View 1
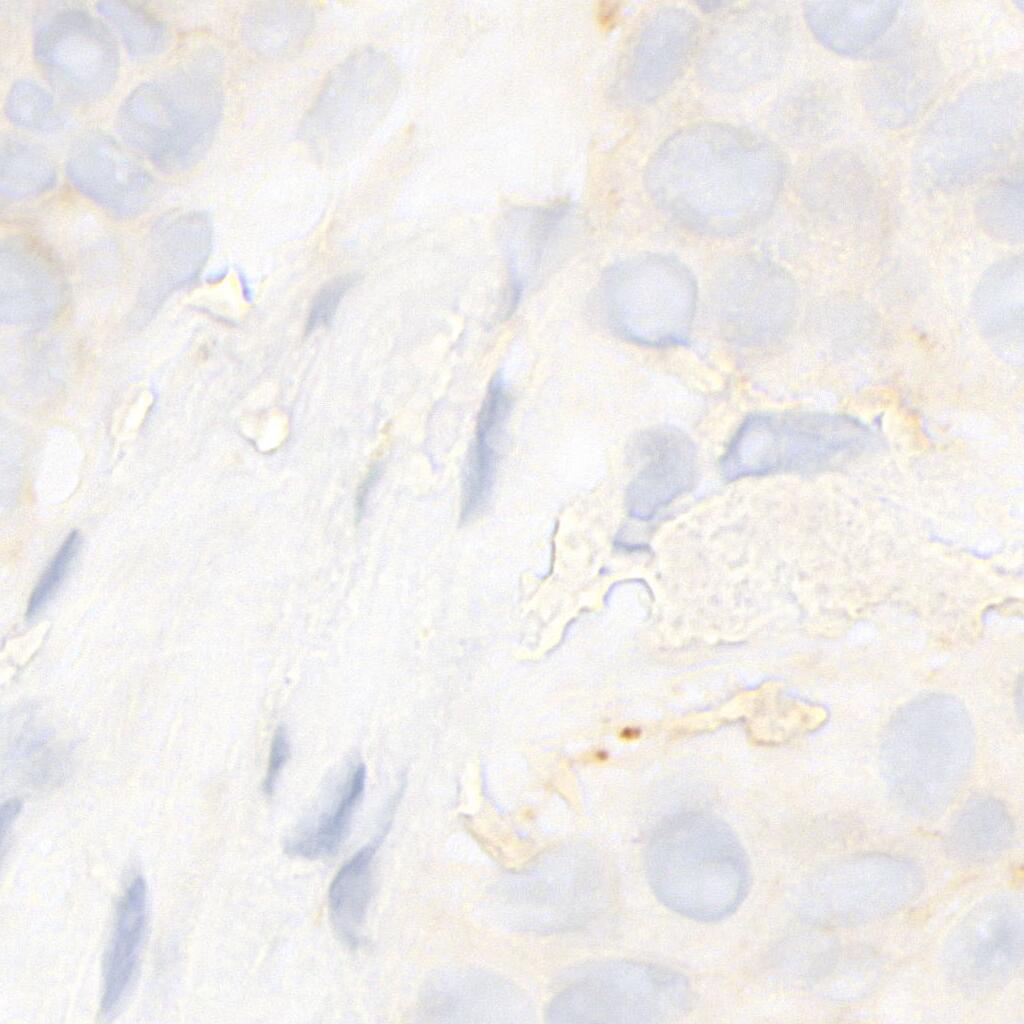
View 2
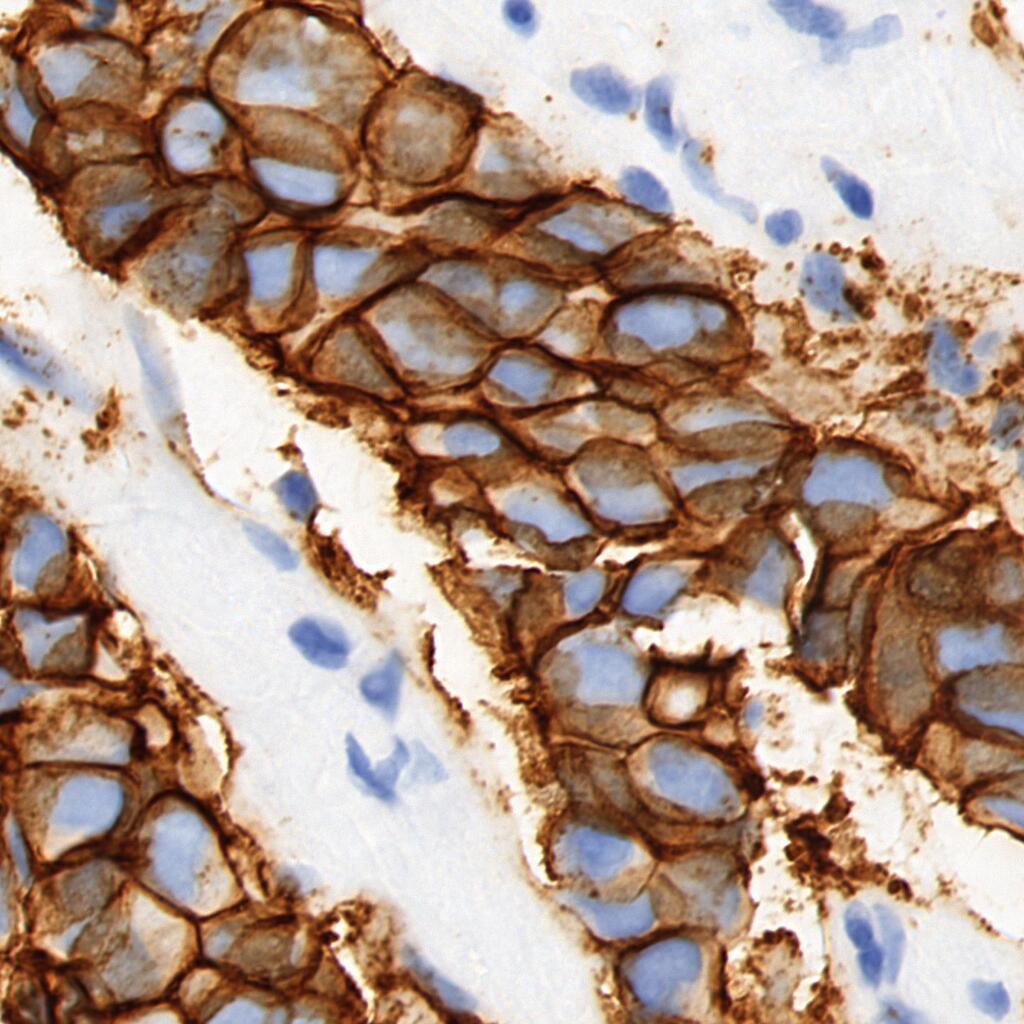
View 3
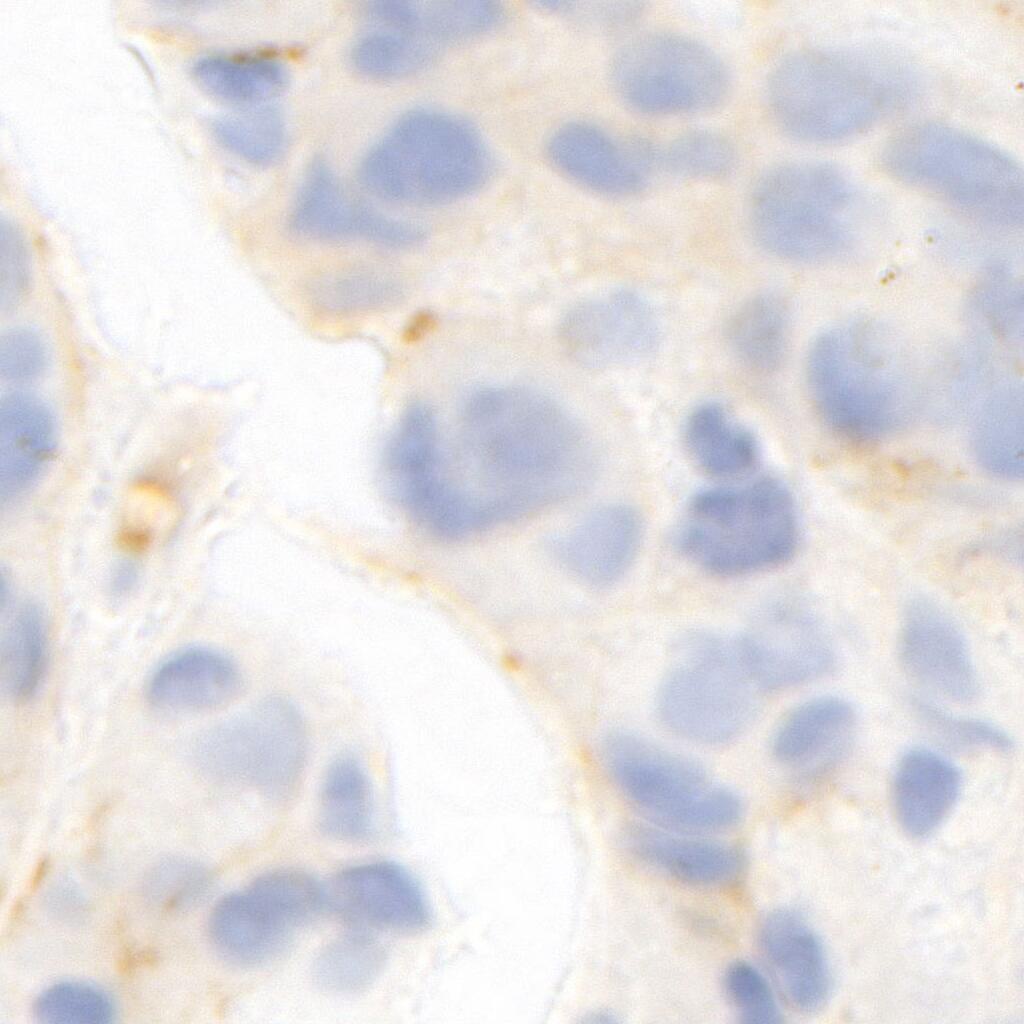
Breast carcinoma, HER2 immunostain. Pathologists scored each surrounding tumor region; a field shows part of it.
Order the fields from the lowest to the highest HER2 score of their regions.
View 1 (0), View 3 (1+), View 2 (3+).
View 1: negative.
View 2: positive.
View 3: negative.